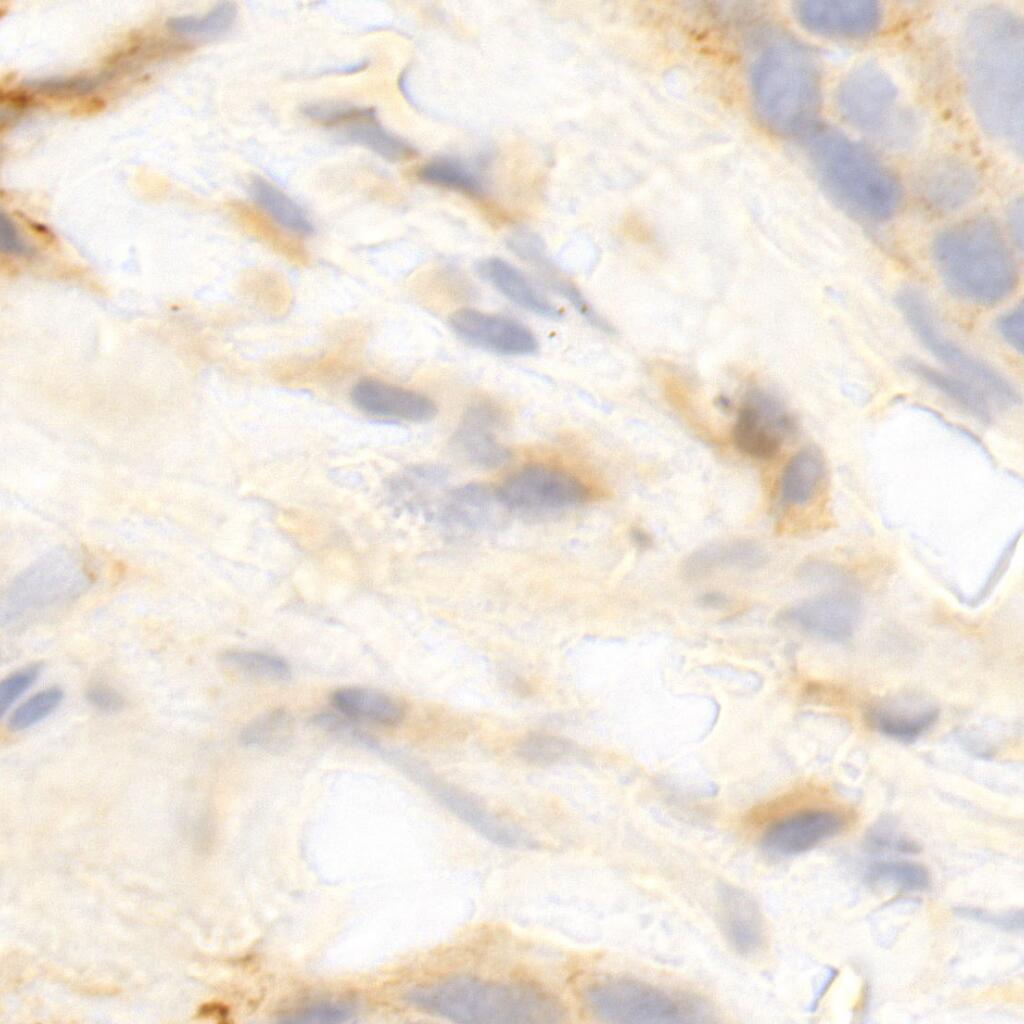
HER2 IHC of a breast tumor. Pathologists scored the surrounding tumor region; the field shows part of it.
The region scores 1+, which is negative.